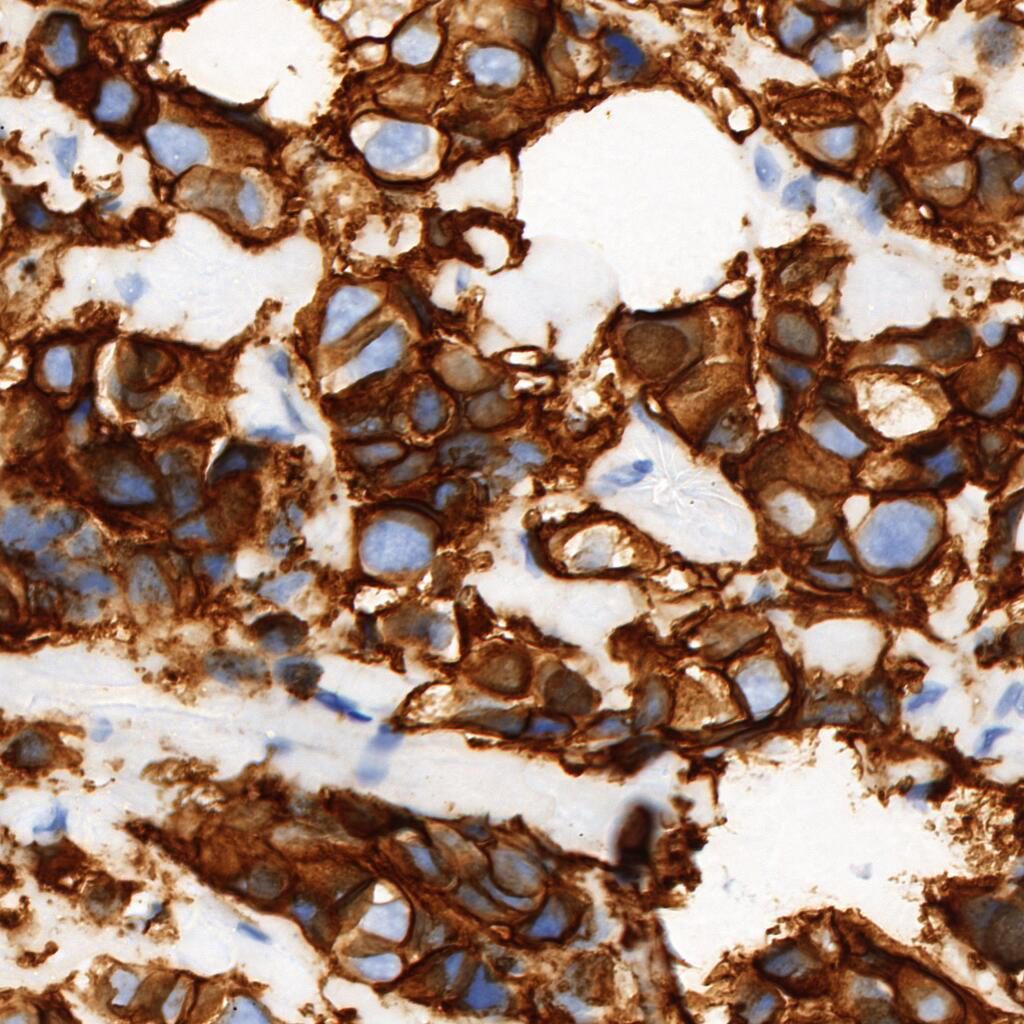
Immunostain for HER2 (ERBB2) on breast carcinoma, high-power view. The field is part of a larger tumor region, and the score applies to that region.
IHC score of the tumor region: 3+, positive. This score means intense, complete circumferential membrane staining in over 10% of tumor cells.